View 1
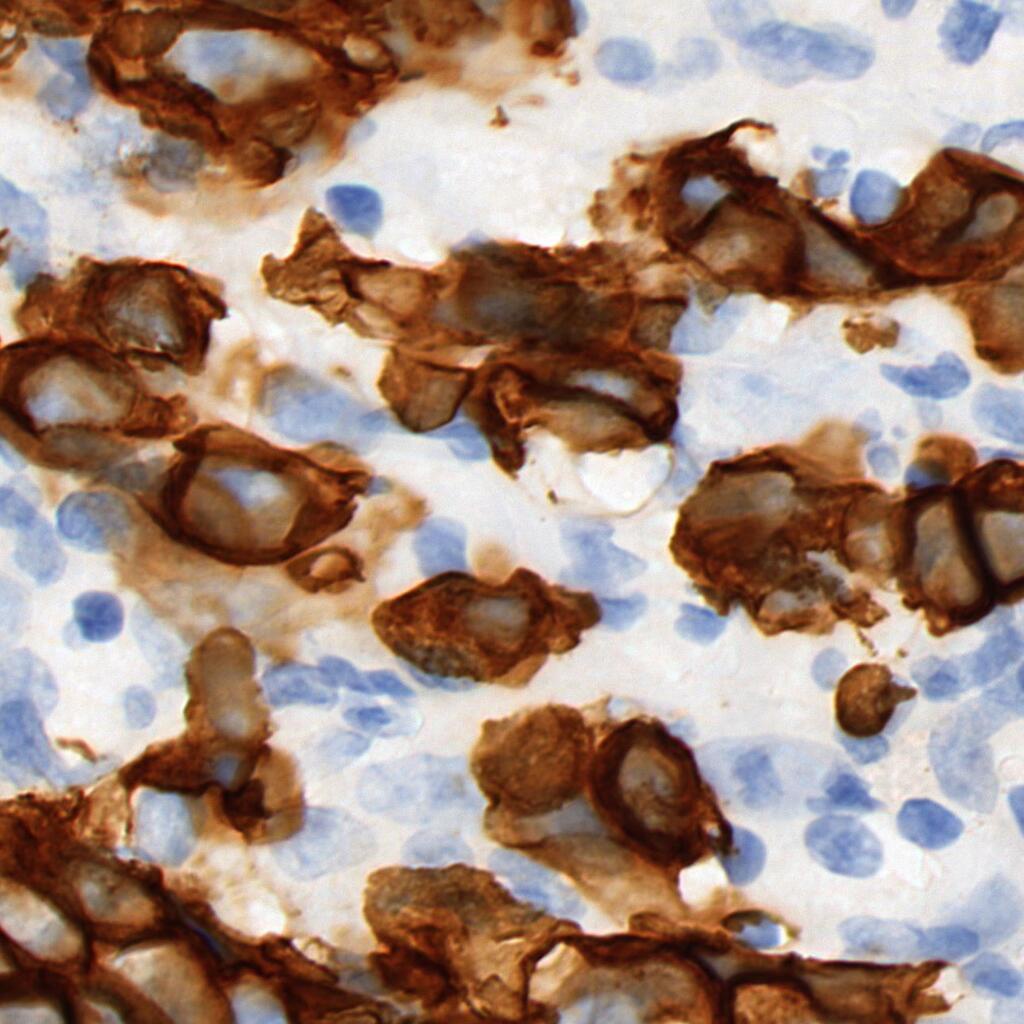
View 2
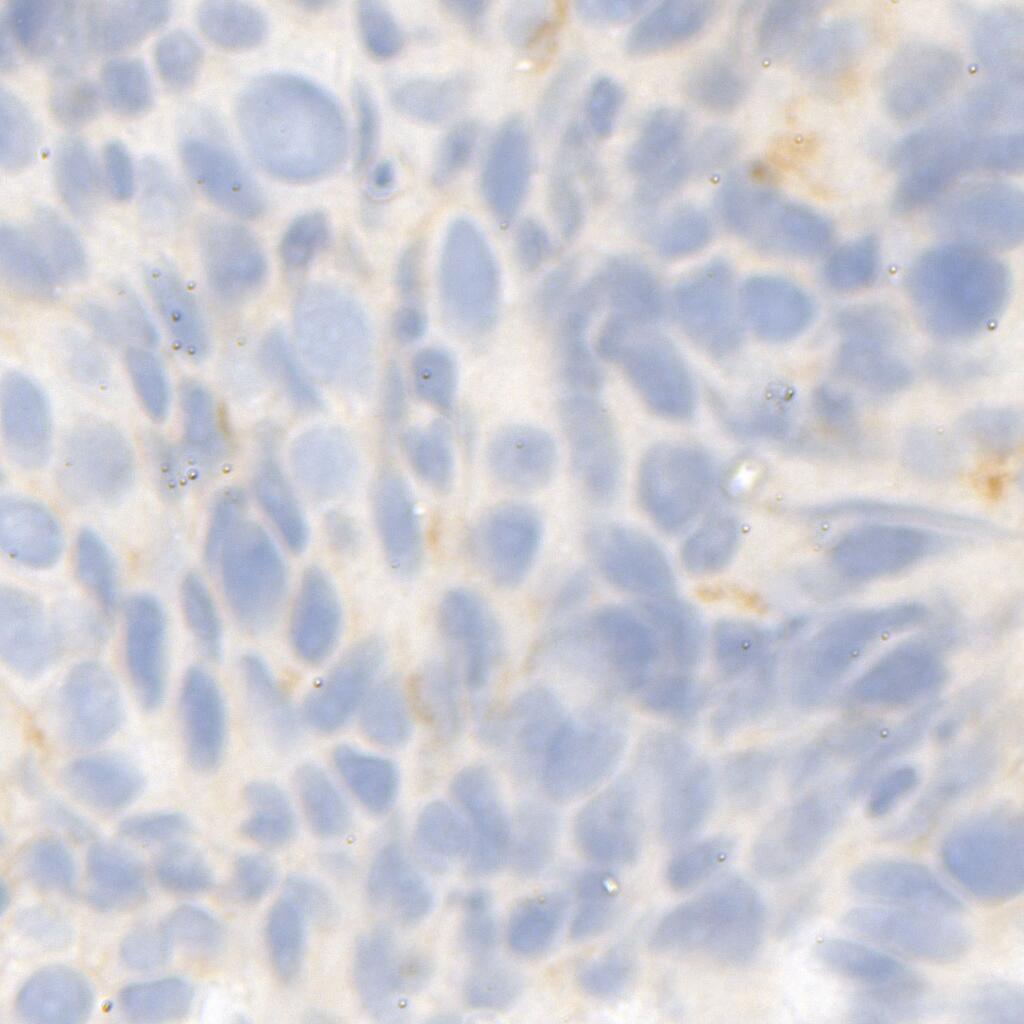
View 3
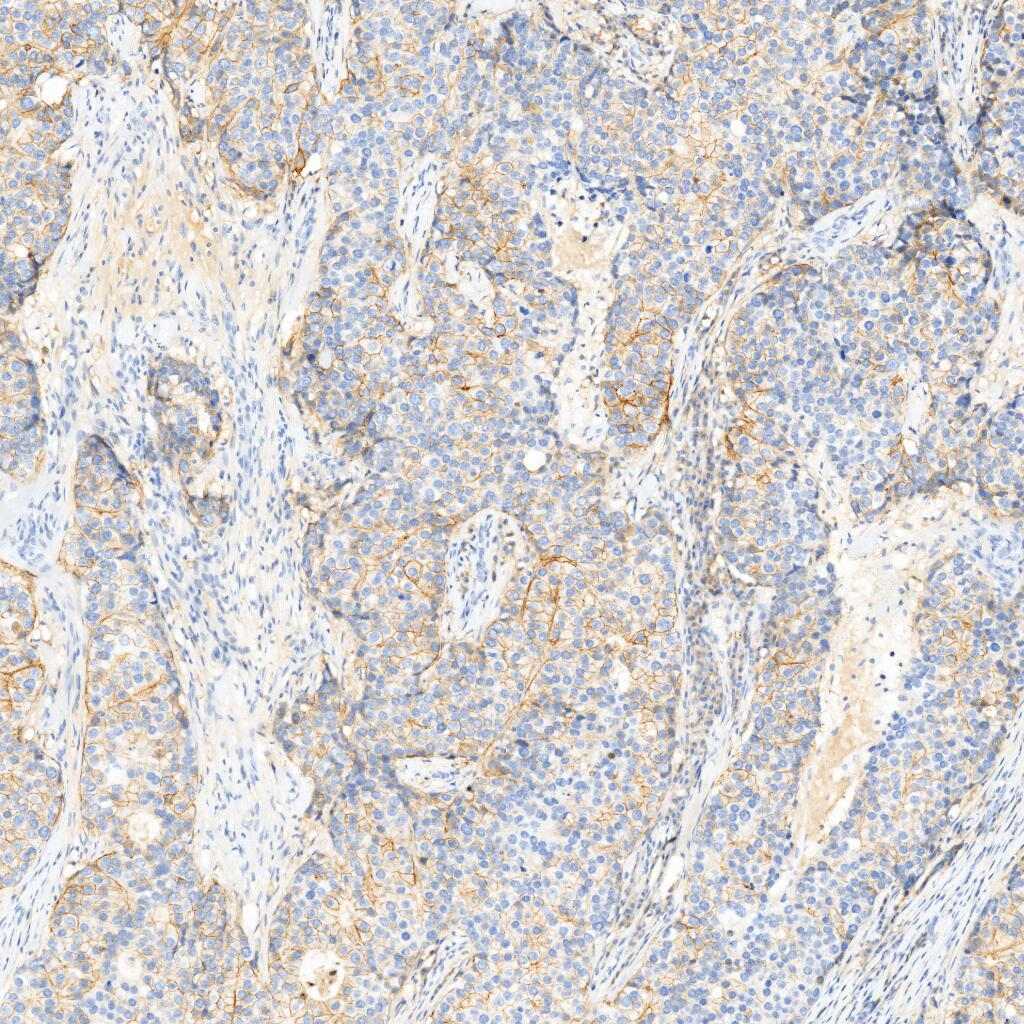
Immunostain for HER2 (ERBB2) on breast carcinoma, high-power view.
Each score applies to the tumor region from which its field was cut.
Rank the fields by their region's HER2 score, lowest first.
View 2 (0), View 3 (2+), View 1 (3+).
View 1: positive.
View 2: negative.
View 3: equivocal.